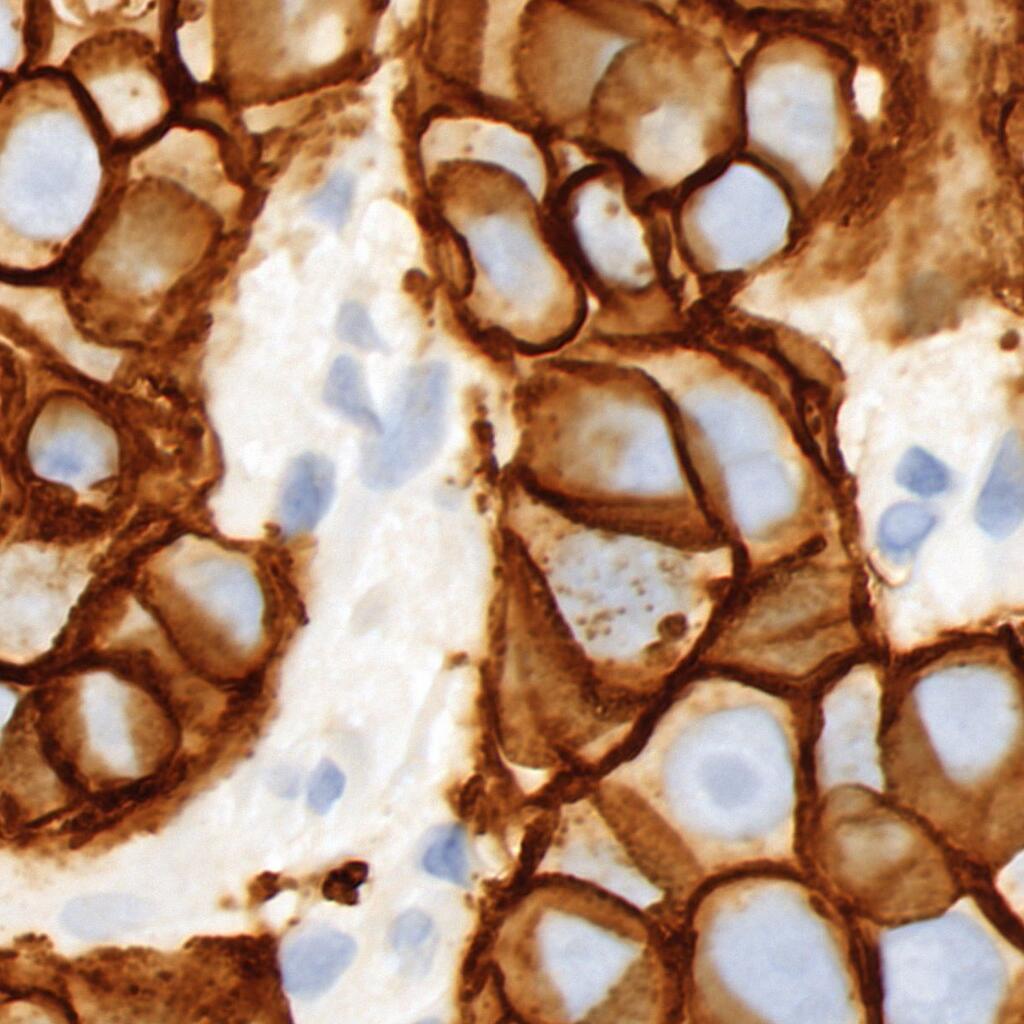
Breast carcinoma, HER2 immunostain.
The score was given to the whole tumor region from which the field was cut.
IHC score of the tumor region: 3+
Interpretation: positive